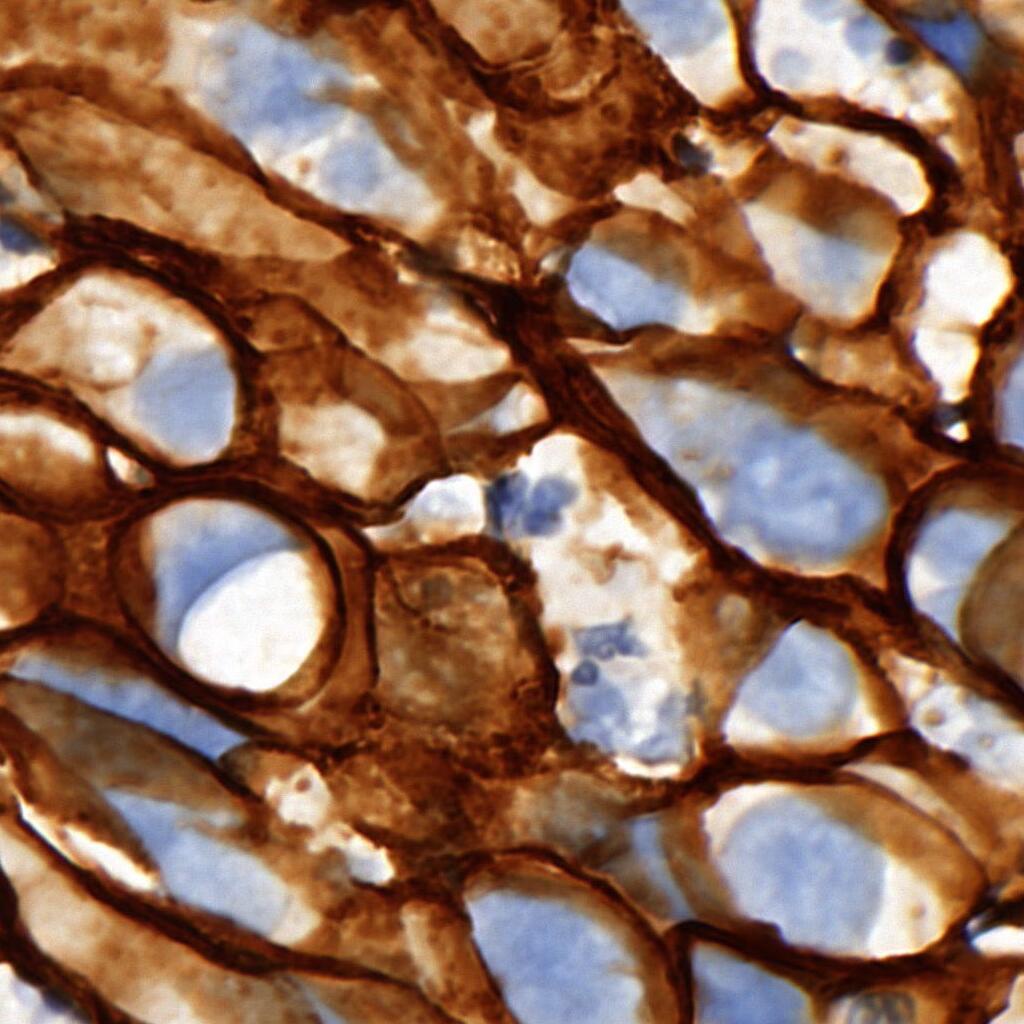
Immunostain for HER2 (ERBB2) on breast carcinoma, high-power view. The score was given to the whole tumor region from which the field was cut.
The region scores 3+, a score defined as strong, complete circumferential membrane staining in more than 10% of tumor cells. The result is positive.